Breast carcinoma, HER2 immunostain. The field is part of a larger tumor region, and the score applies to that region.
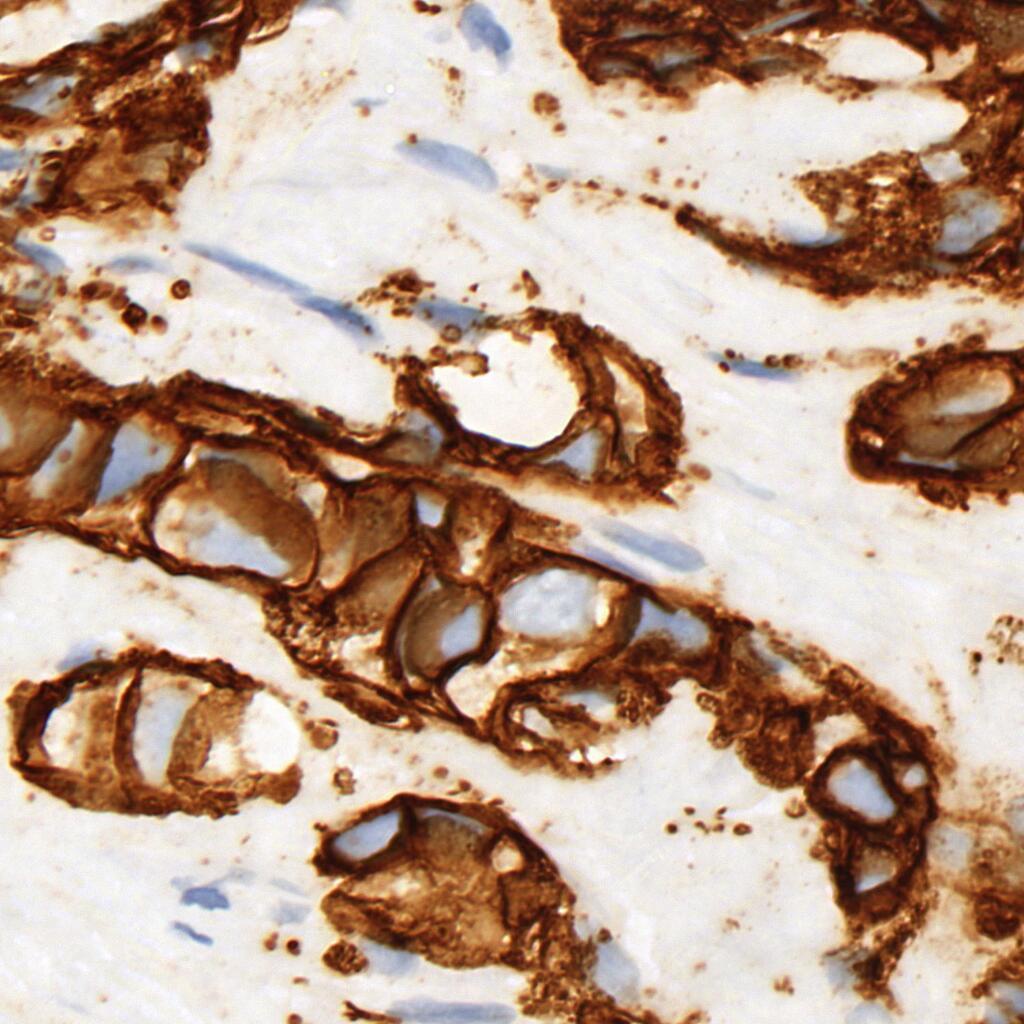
Region's HER2 IHC score: 3+
Interpretation: positive